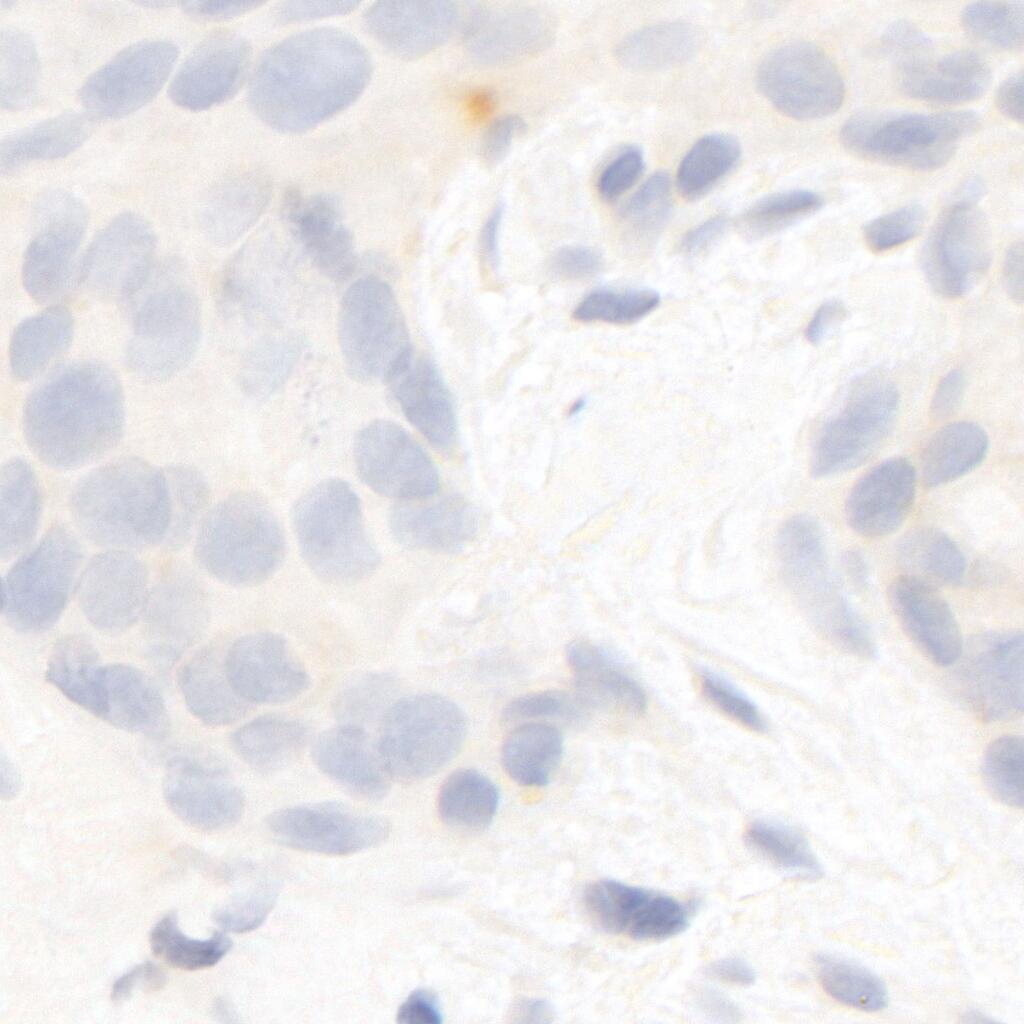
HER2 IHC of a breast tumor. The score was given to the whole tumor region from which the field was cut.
The region scores 0, which is negative.